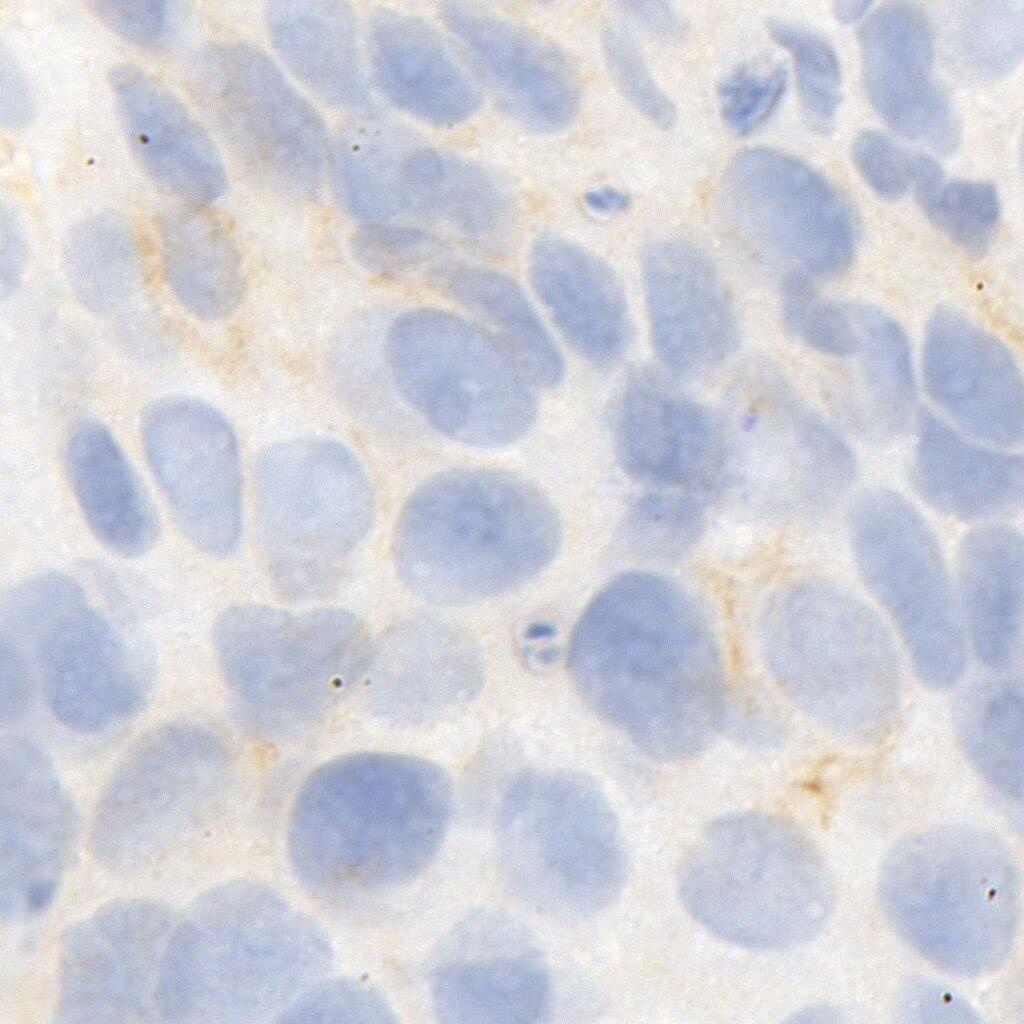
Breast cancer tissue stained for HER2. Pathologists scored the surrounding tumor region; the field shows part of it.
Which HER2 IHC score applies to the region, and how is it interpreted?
HER2 score of the region: 0, negative.